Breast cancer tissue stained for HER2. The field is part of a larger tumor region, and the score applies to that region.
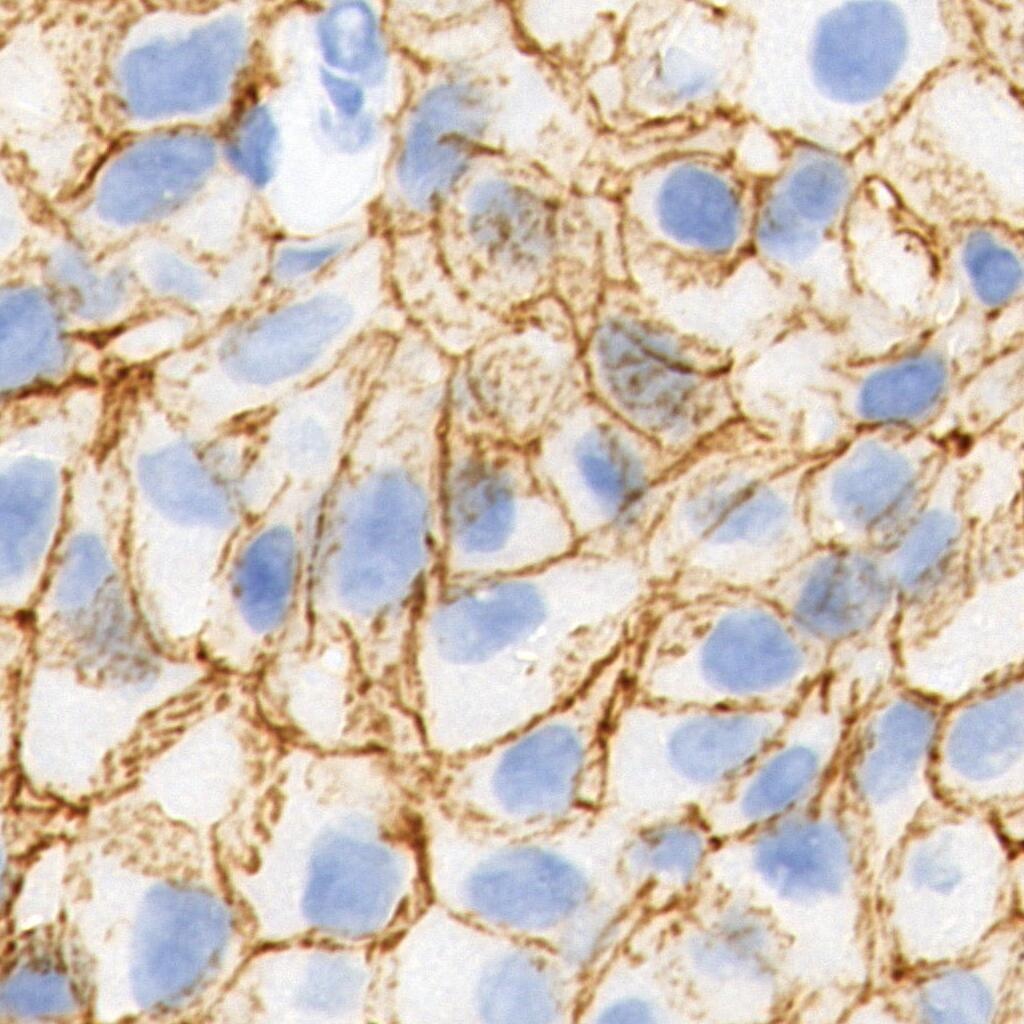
HER2 score of the region: 2+
Interpretation: equivocal